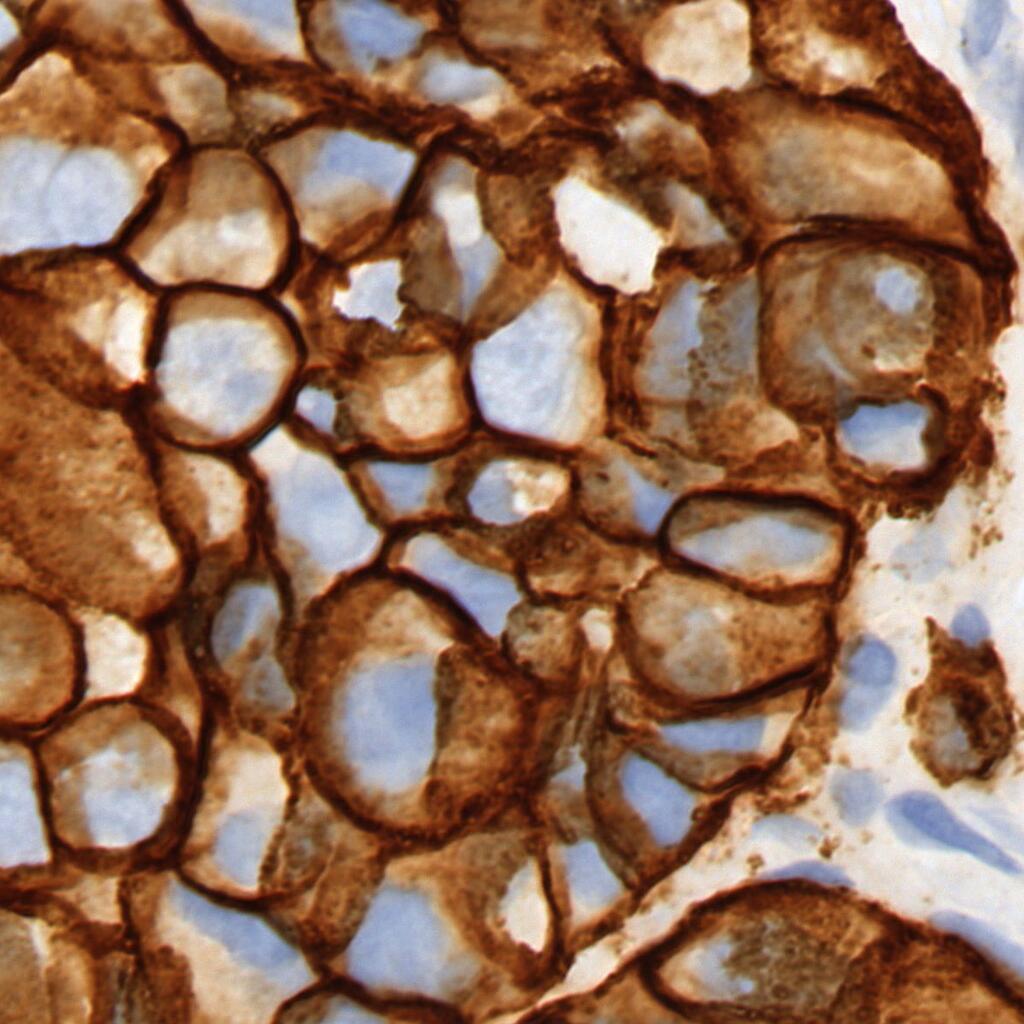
Breast carcinoma, HER2 immunostain.
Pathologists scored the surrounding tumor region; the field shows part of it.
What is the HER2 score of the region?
HER2 score of the region: 3+ (positive).